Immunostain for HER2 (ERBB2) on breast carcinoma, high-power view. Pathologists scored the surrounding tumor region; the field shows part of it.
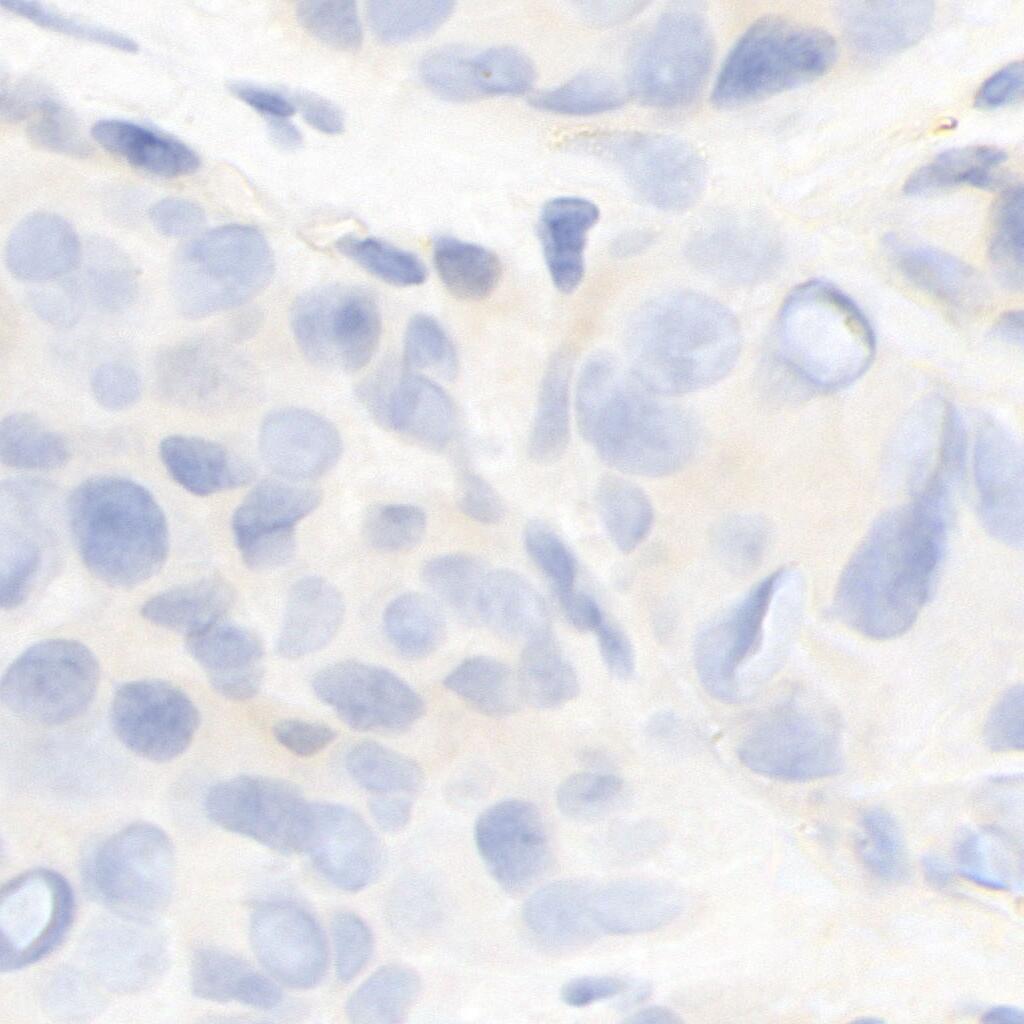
The region scores 0, which is negative.